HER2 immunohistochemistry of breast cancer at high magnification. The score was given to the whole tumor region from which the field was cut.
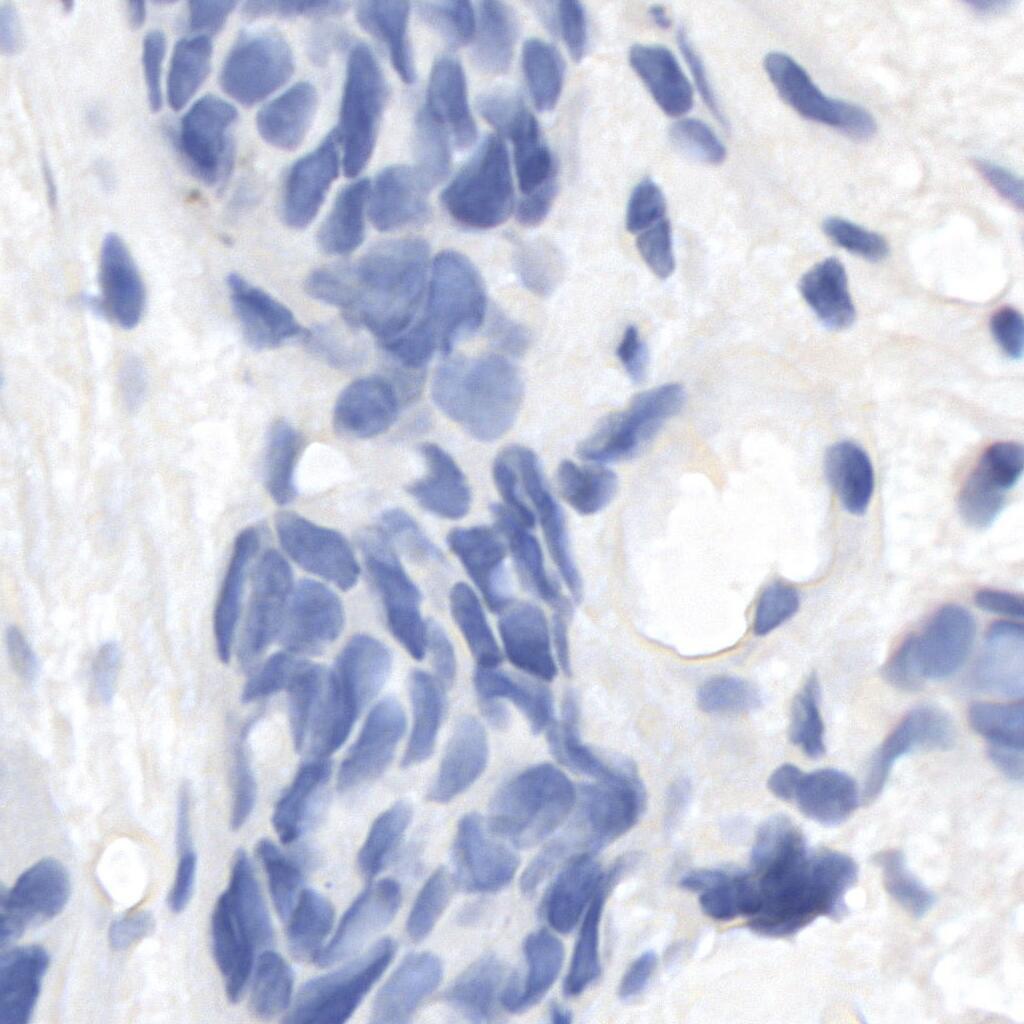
Region's HER2 IHC score: 0 (negative).